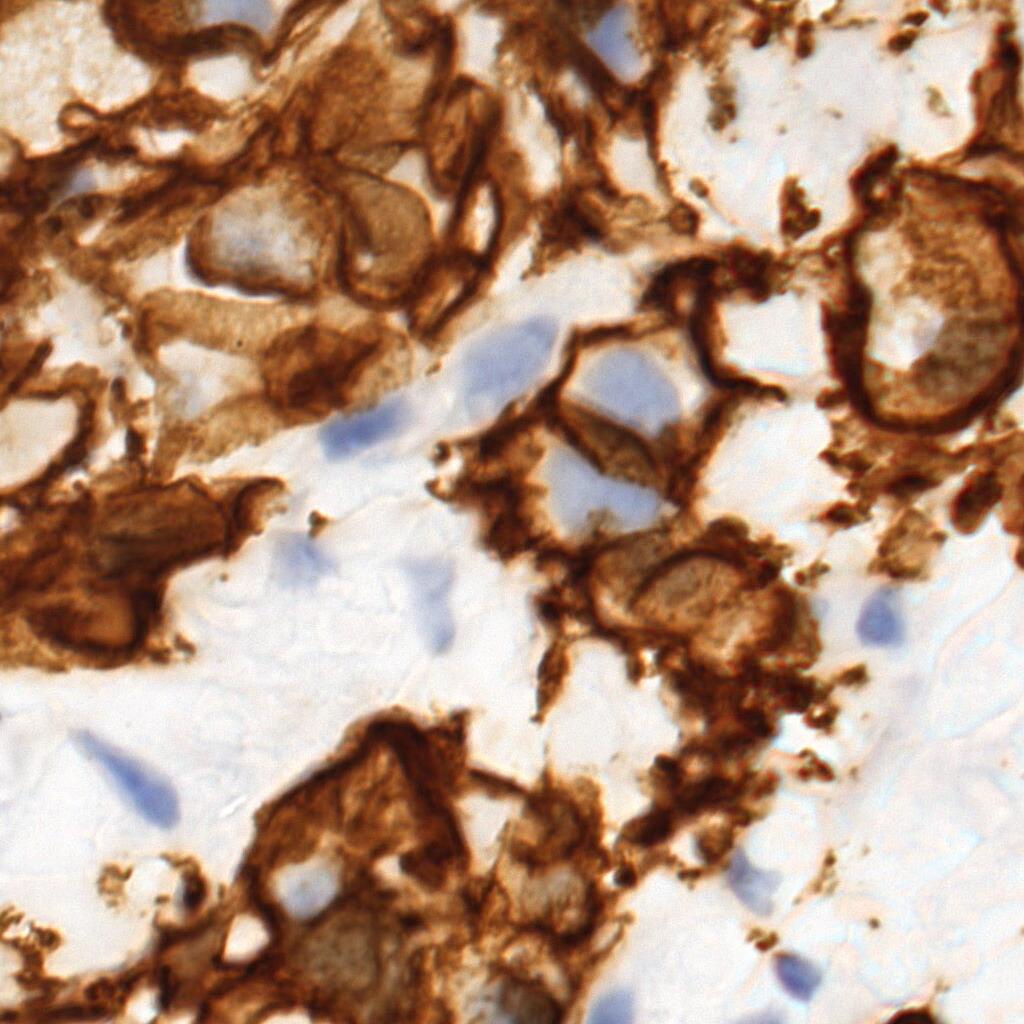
HER2 IHC of a breast tumor.
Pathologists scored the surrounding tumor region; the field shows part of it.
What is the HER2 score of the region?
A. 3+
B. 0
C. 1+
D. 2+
A. 3+